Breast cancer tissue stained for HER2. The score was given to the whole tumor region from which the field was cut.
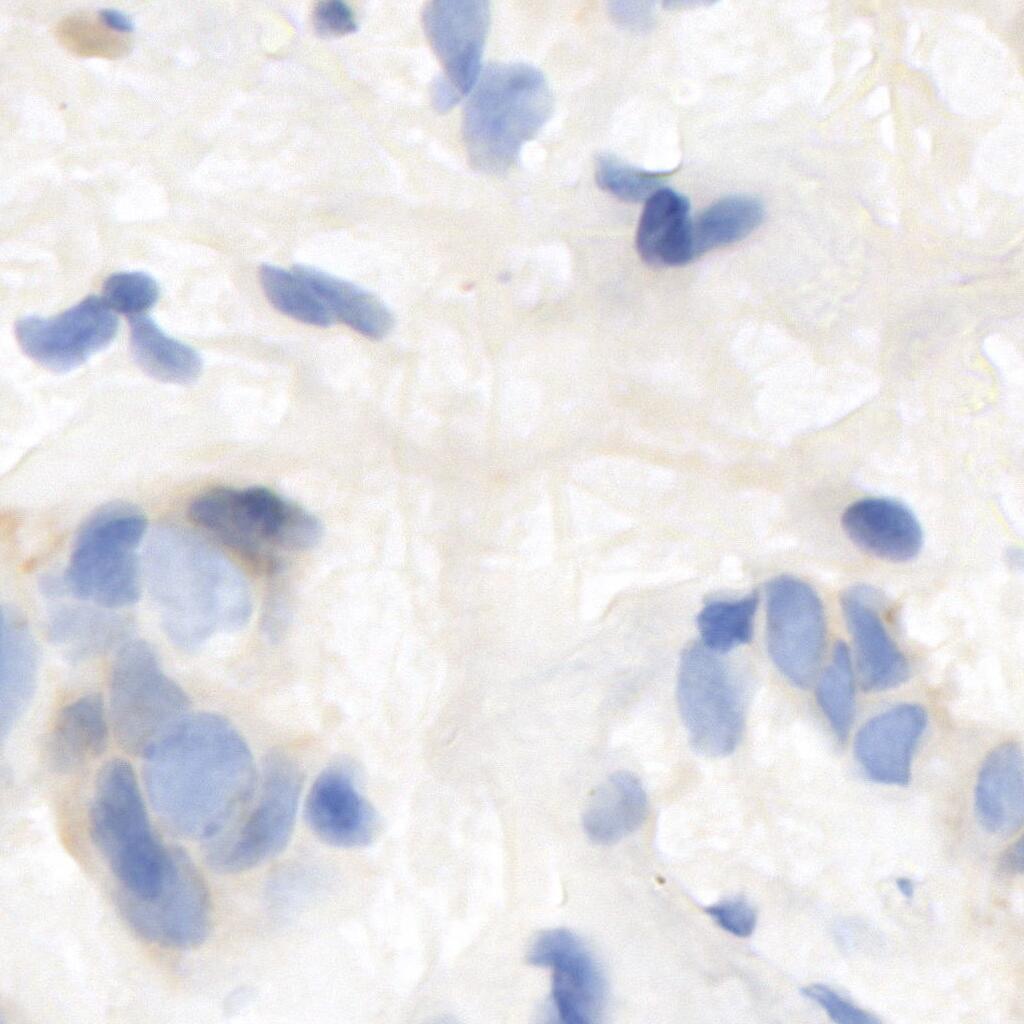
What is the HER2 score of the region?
IHC score of the tumor region: 1+ (negative).